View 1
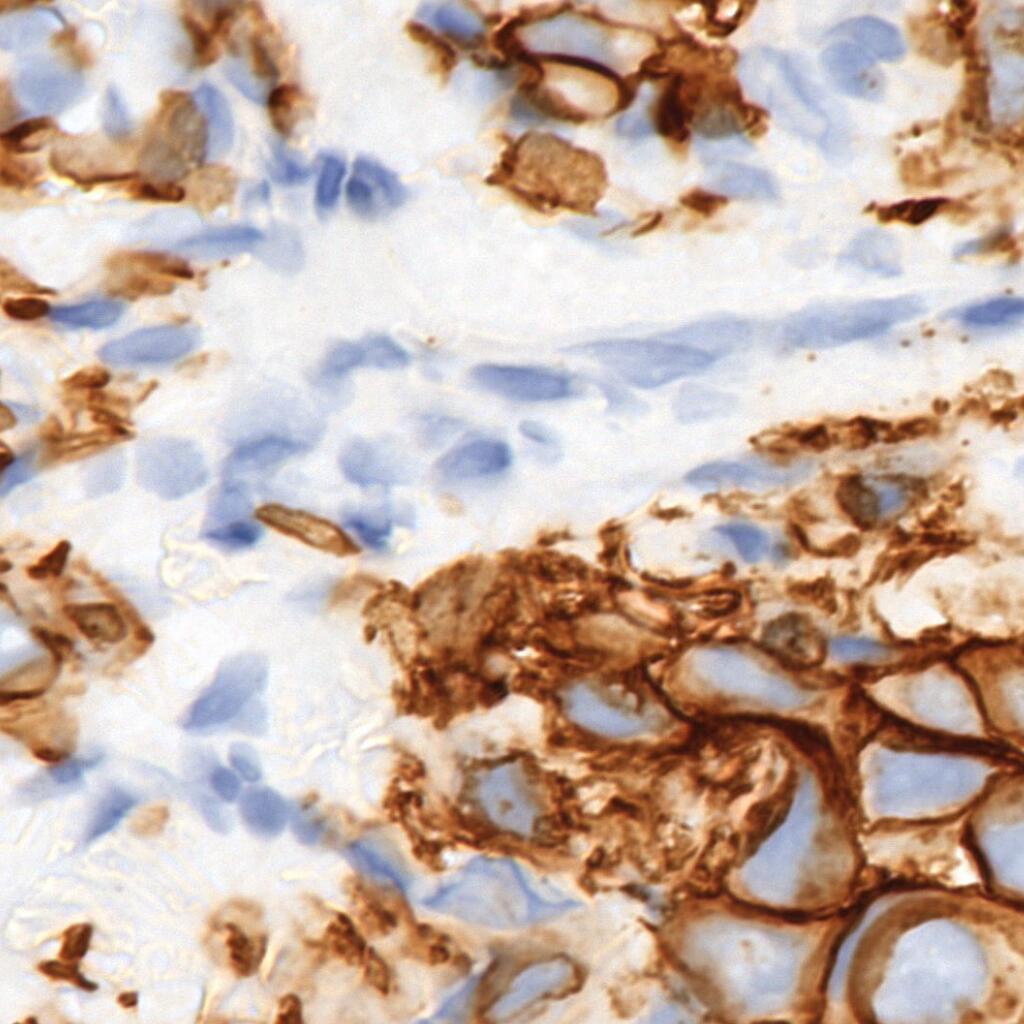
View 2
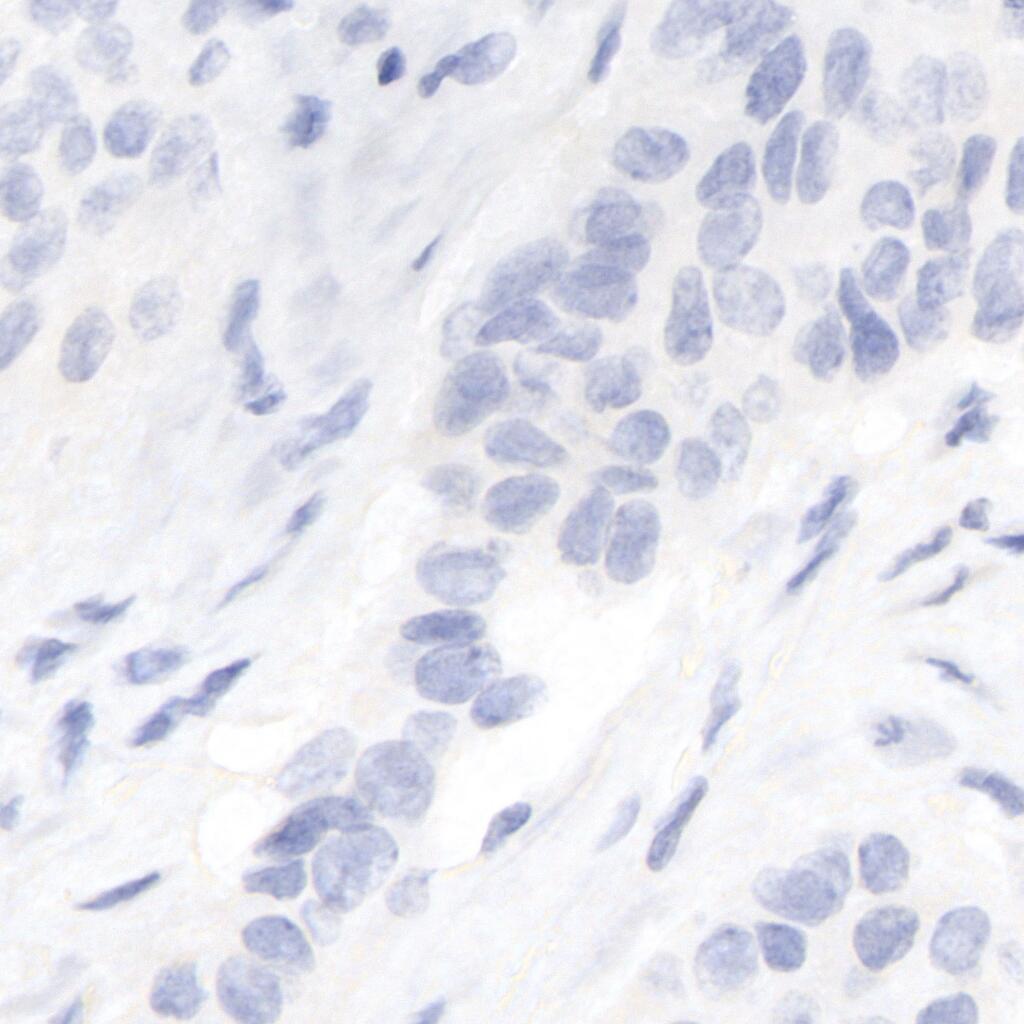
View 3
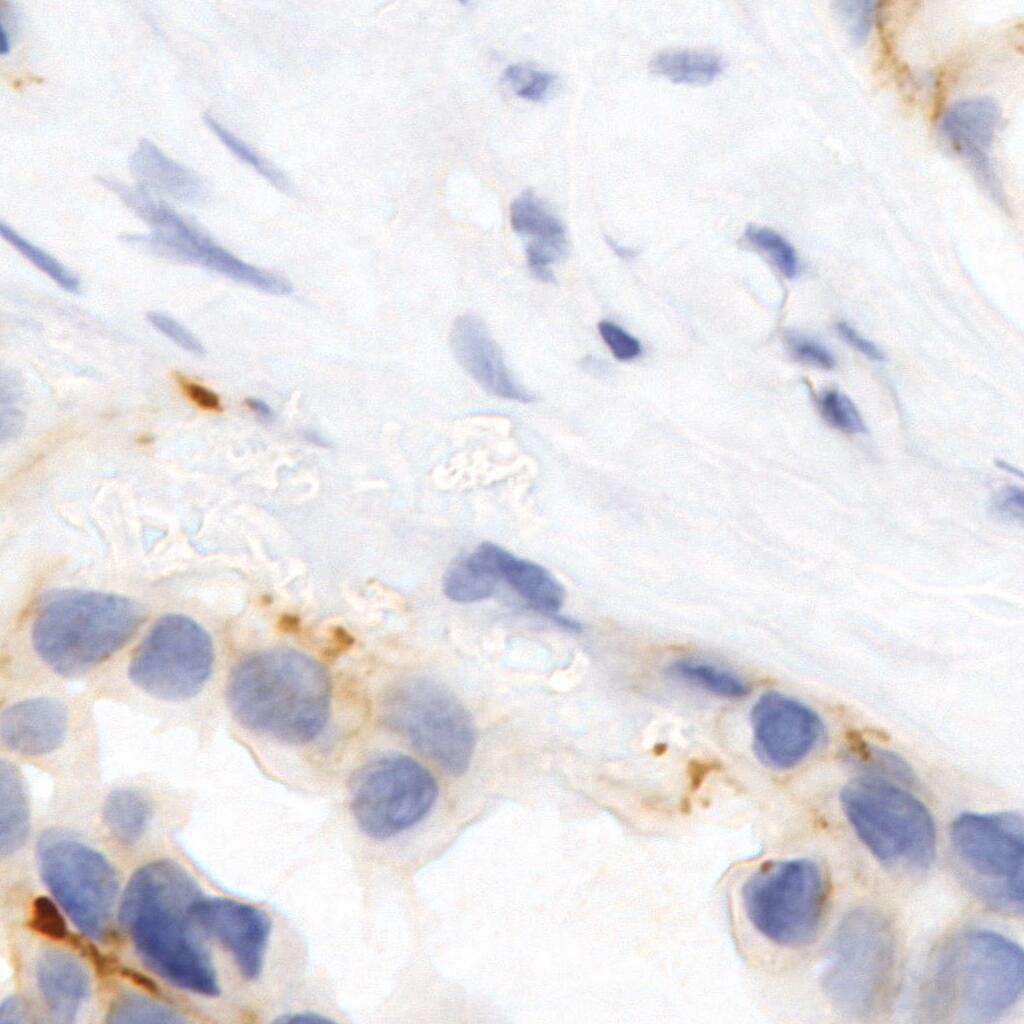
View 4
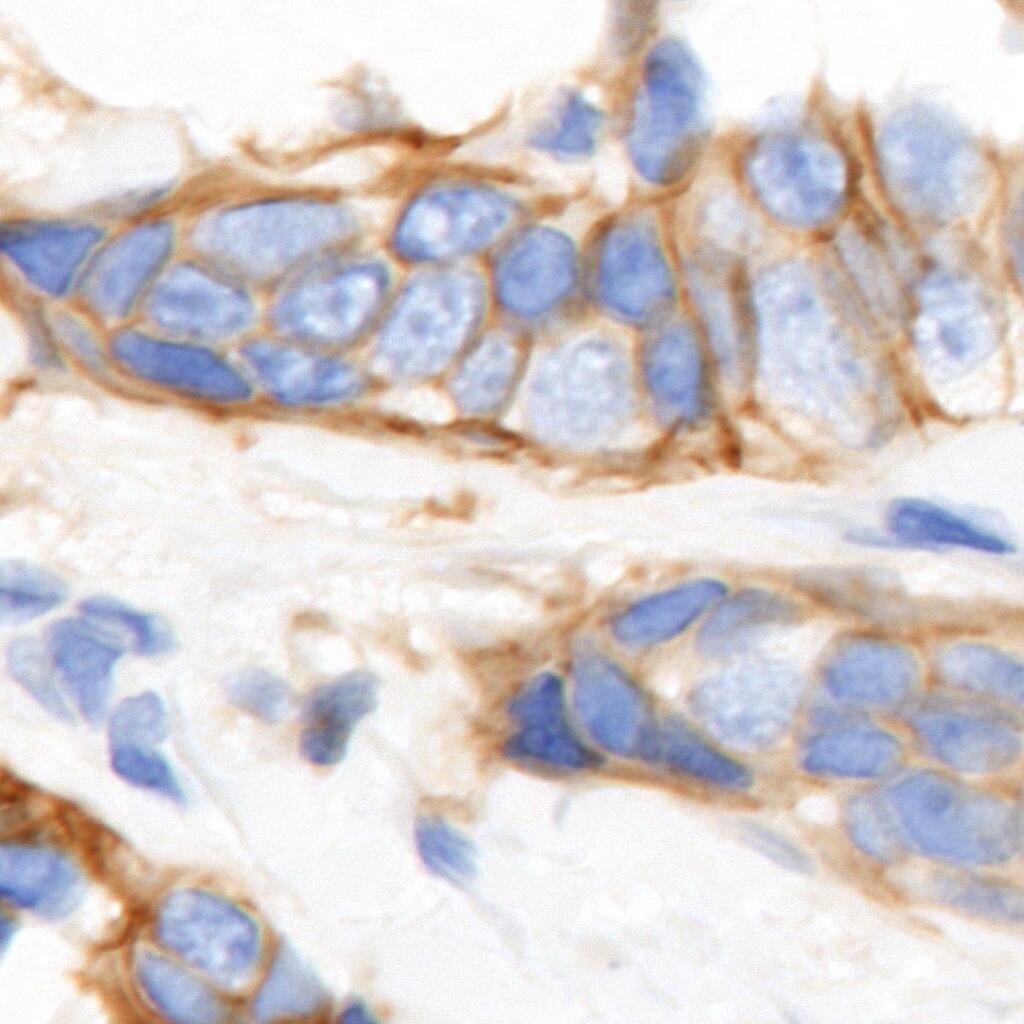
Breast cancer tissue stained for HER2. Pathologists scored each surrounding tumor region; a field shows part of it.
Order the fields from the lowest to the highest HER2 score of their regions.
View 2 (0), View 3 (1+), View 4 (2+), View 1 (3+).
View 1: positive.
View 2: negative.
View 3: negative.
View 4: equivocal.